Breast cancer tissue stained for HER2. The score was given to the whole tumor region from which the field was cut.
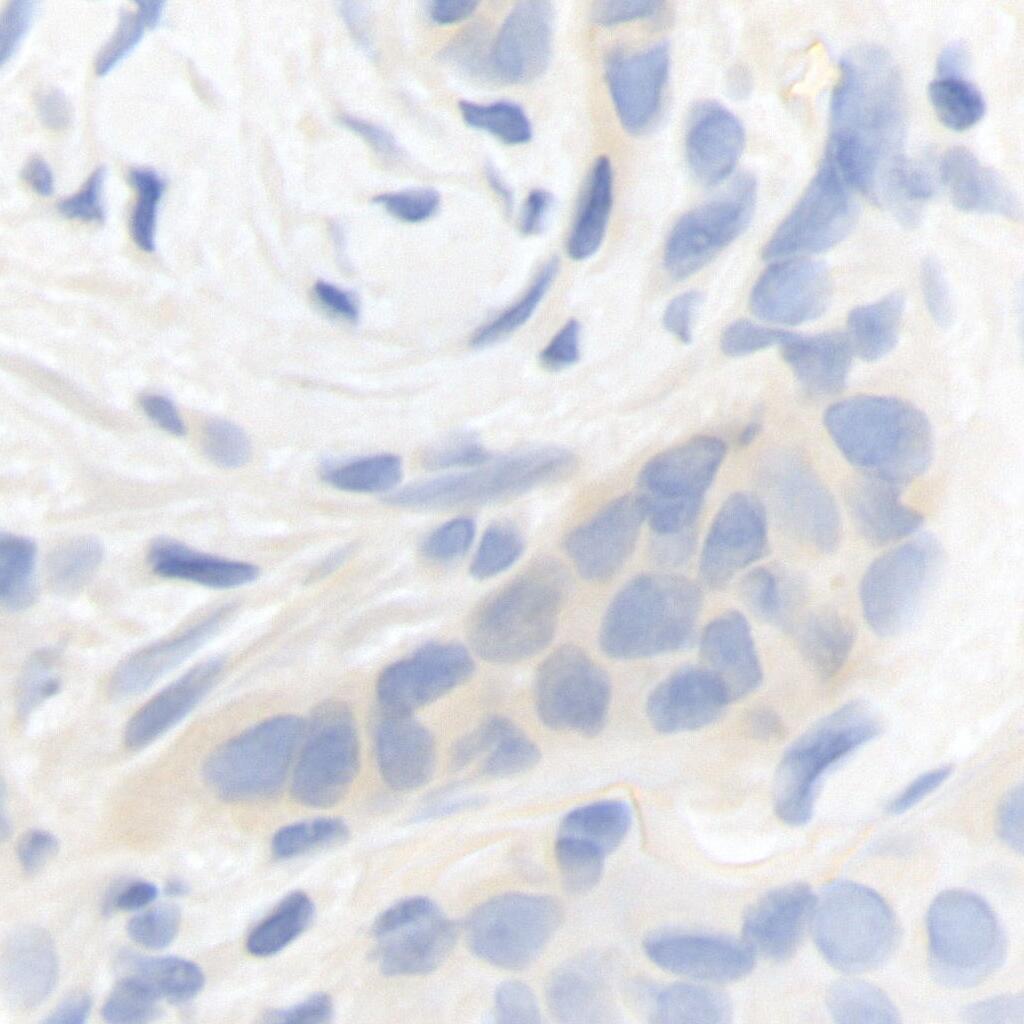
IHC score of the tumor region: 0, negative.